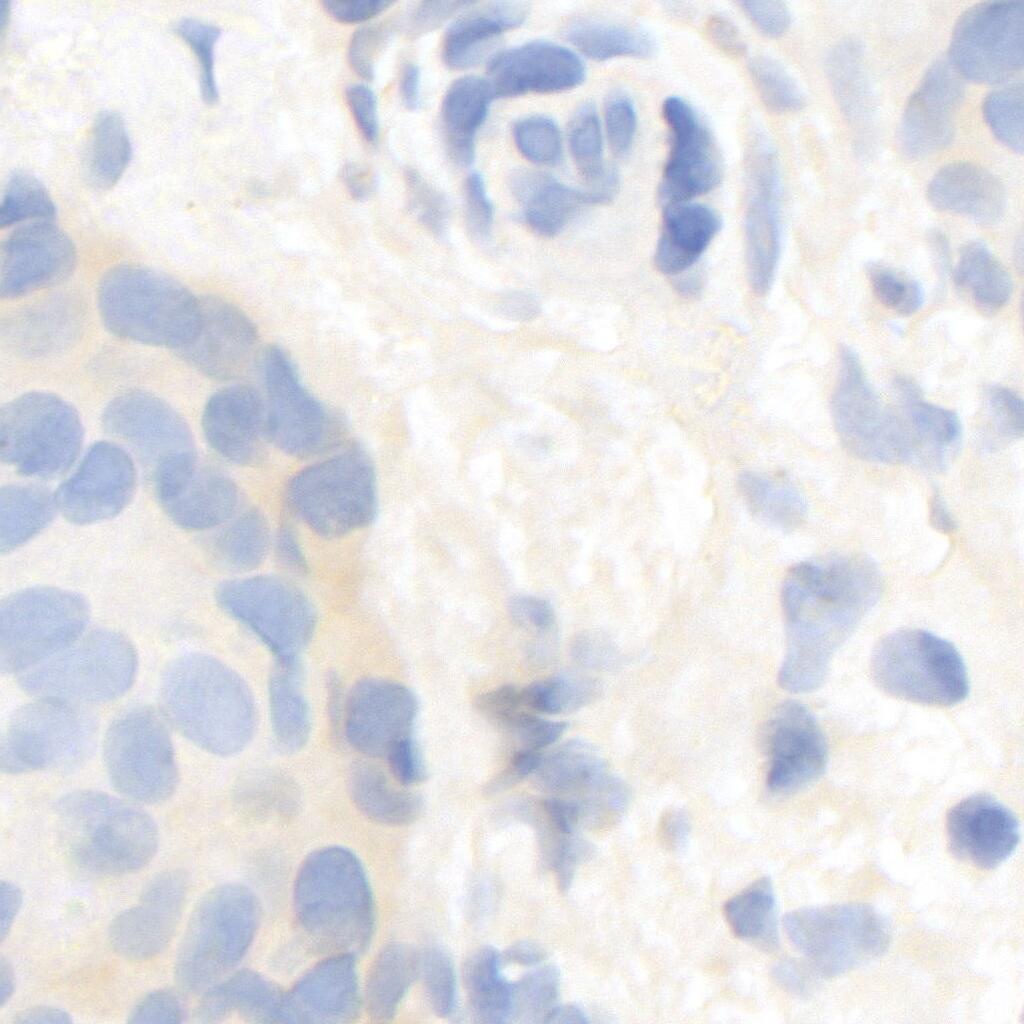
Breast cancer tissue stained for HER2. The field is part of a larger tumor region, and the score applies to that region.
HER2 score of the region: 0, negative.